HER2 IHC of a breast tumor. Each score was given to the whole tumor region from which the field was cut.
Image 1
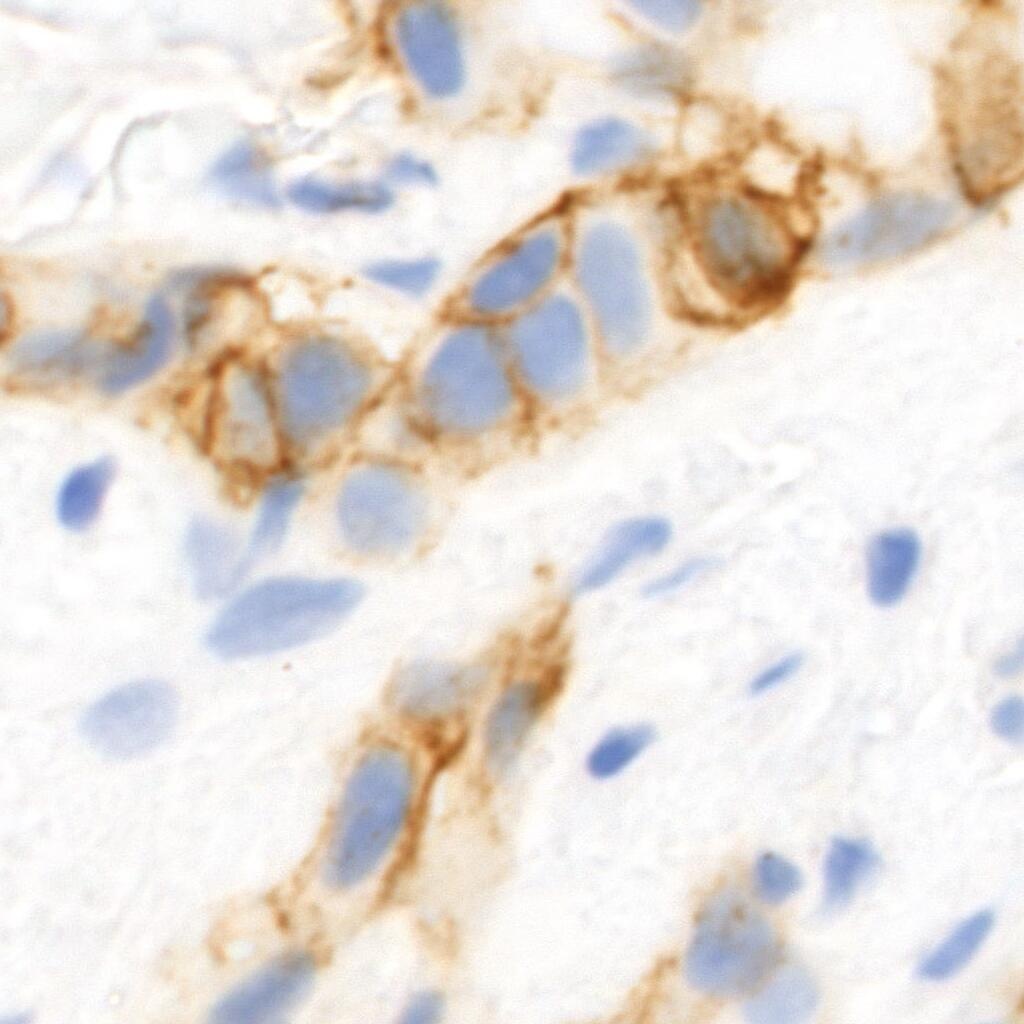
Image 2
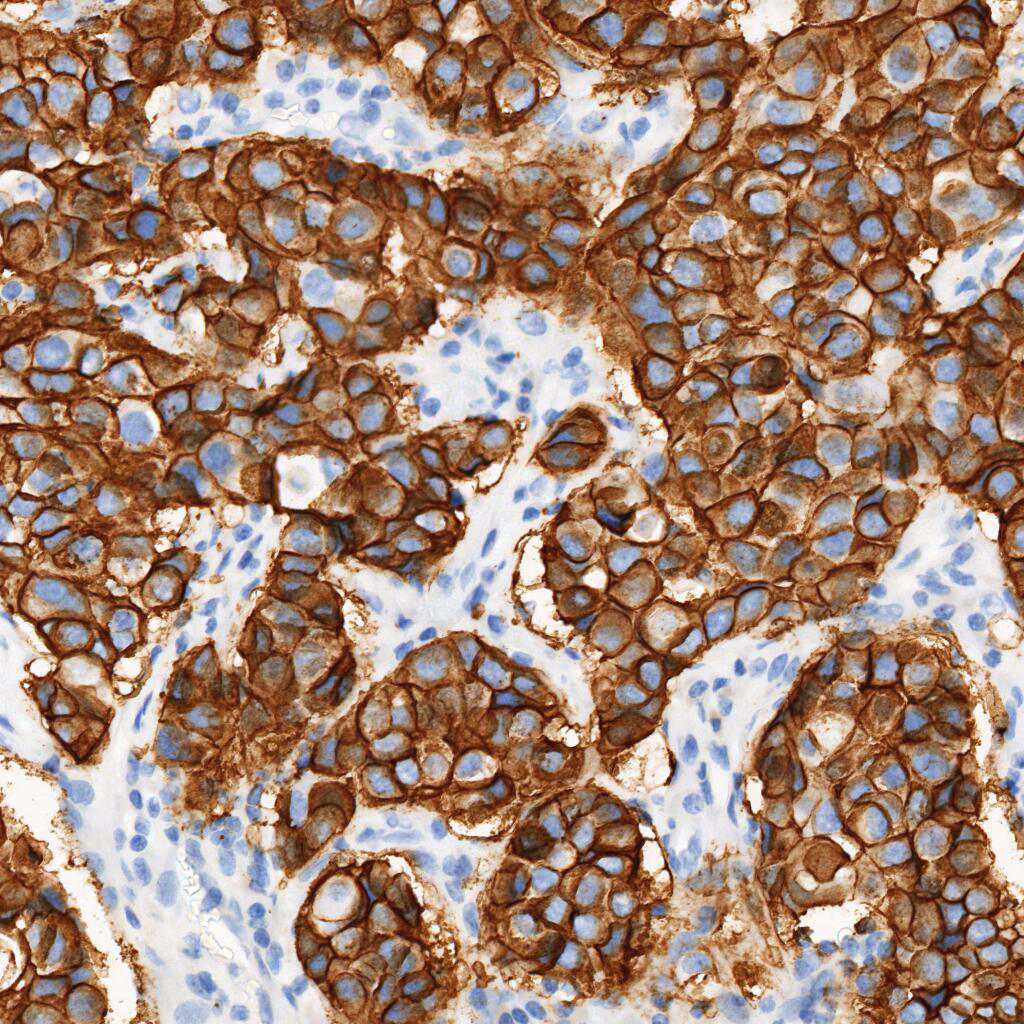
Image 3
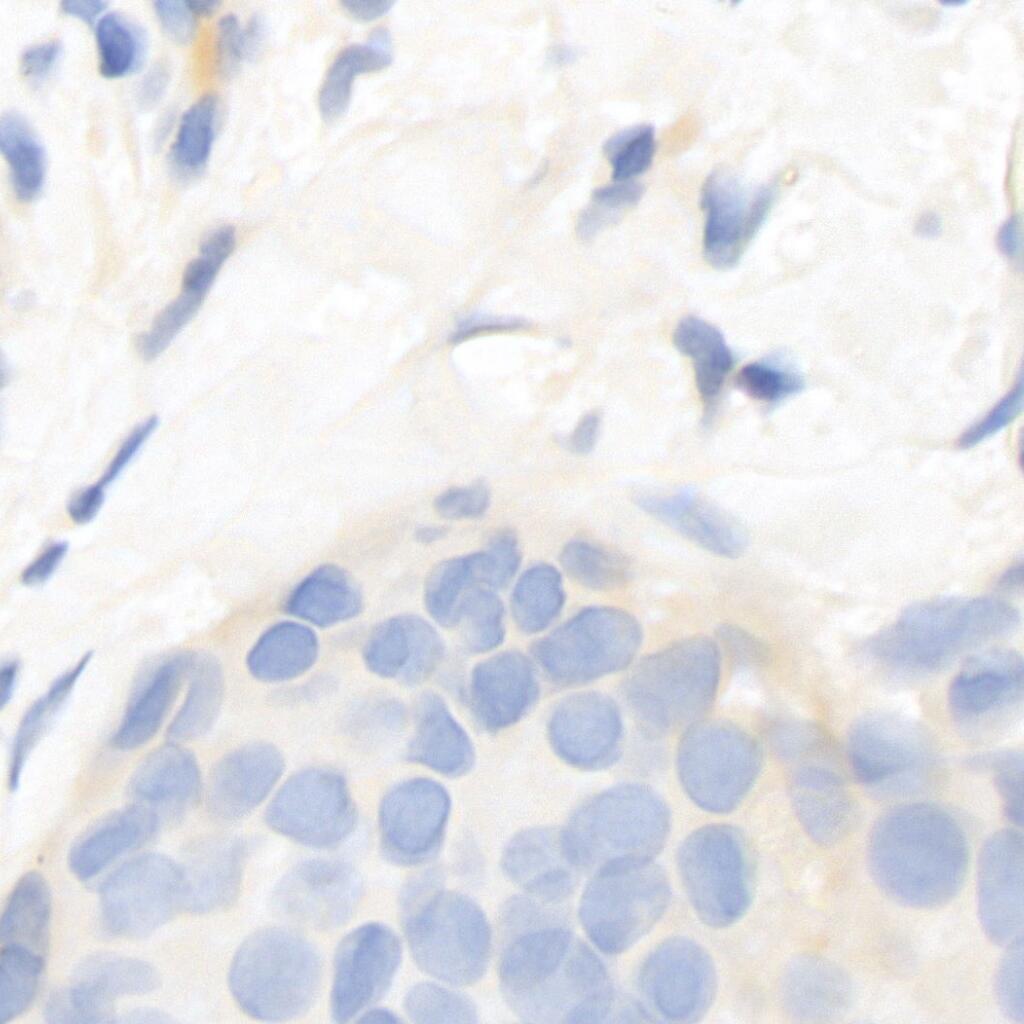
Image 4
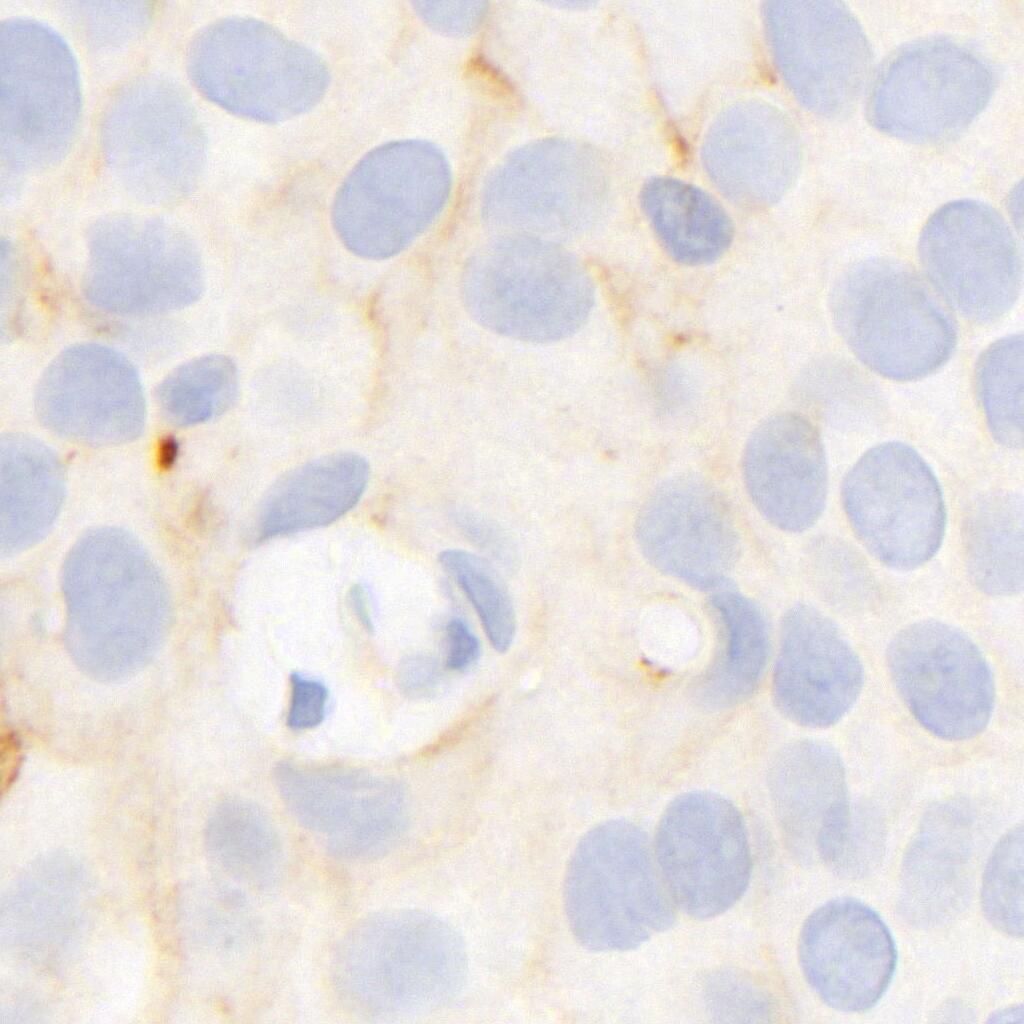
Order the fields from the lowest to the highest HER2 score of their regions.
Image 3 (0), Image 4 (1+), Image 1 (2+), Image 2 (3+).
Image 1: equivocal.
Image 2: positive.
Image 3: negative.
Image 4: negative.